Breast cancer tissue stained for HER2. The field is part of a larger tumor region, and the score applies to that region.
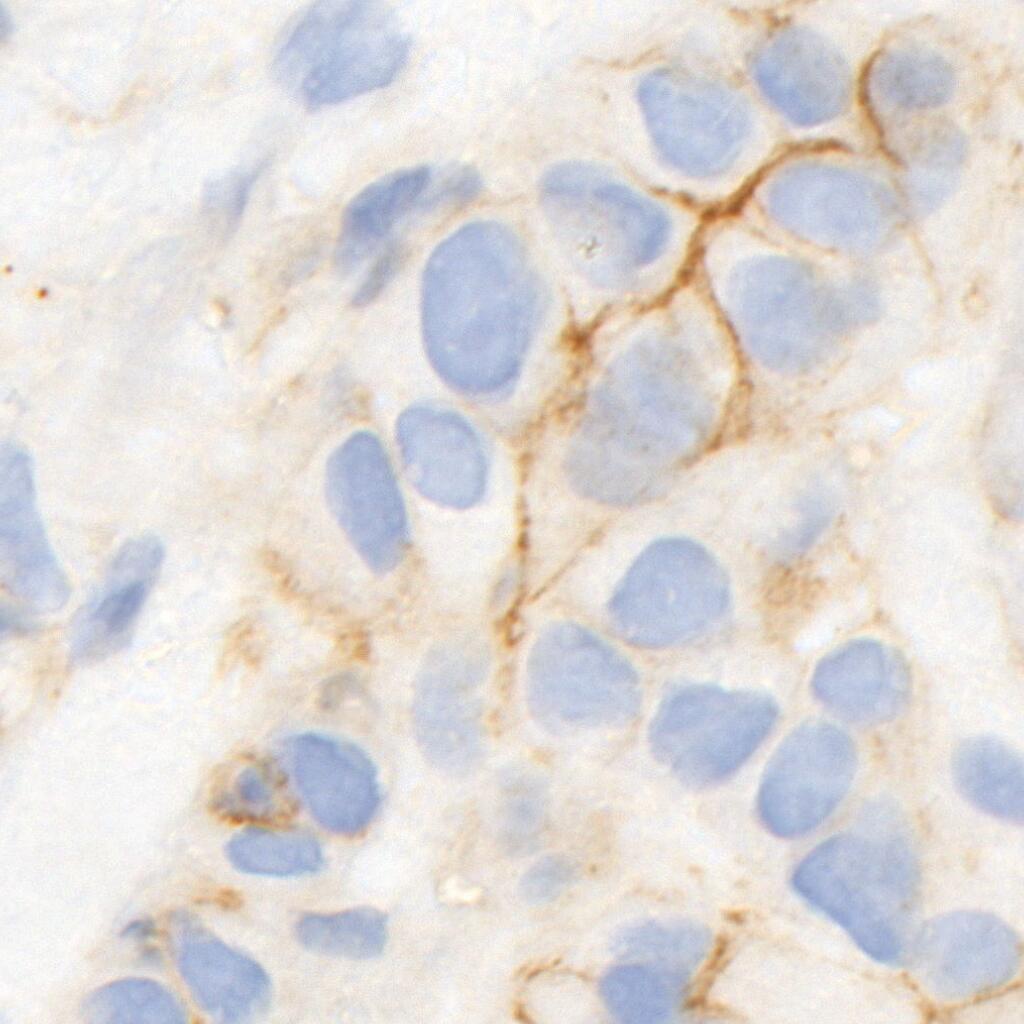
IHC score of the tumor region: 1+
Interpretation: negative